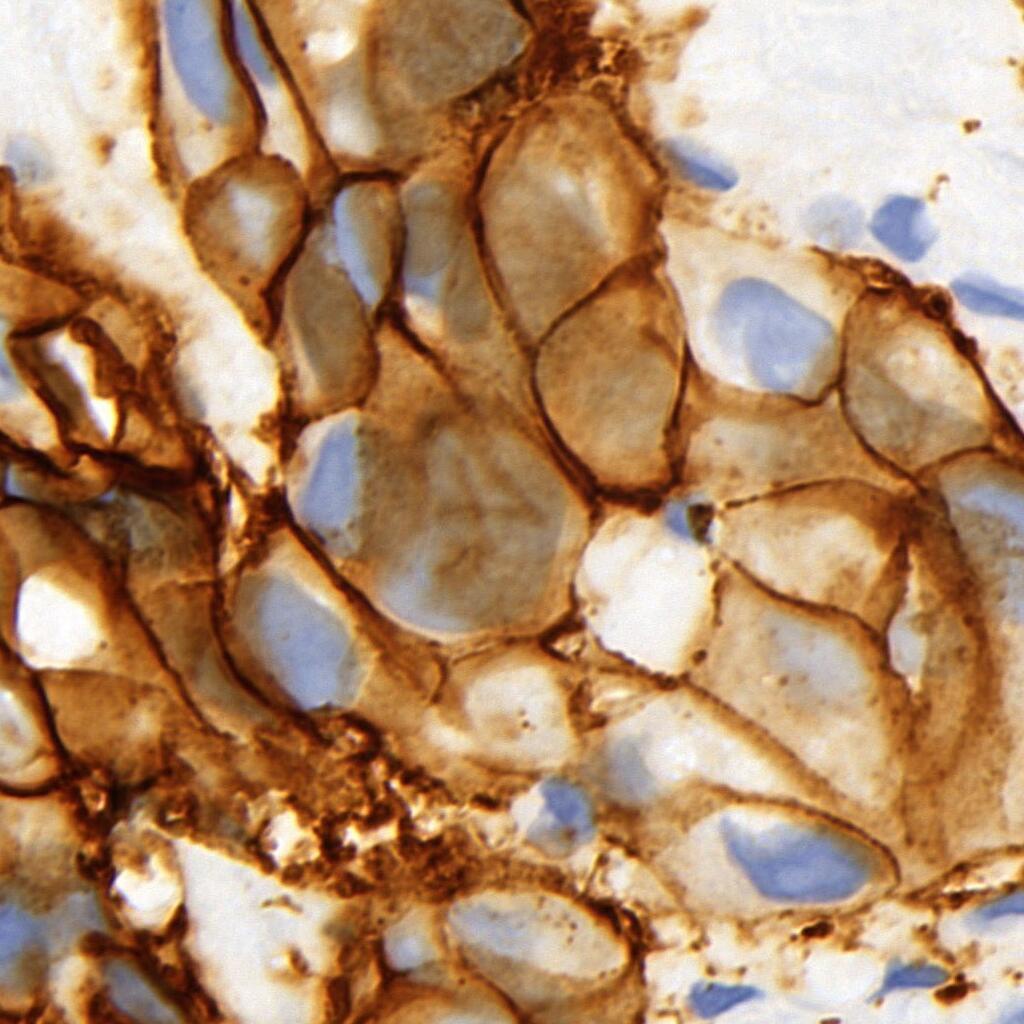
HER2 IHC of a breast tumor.
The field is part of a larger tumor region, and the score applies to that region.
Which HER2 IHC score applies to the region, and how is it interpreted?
The region scores 3+, which is positive.